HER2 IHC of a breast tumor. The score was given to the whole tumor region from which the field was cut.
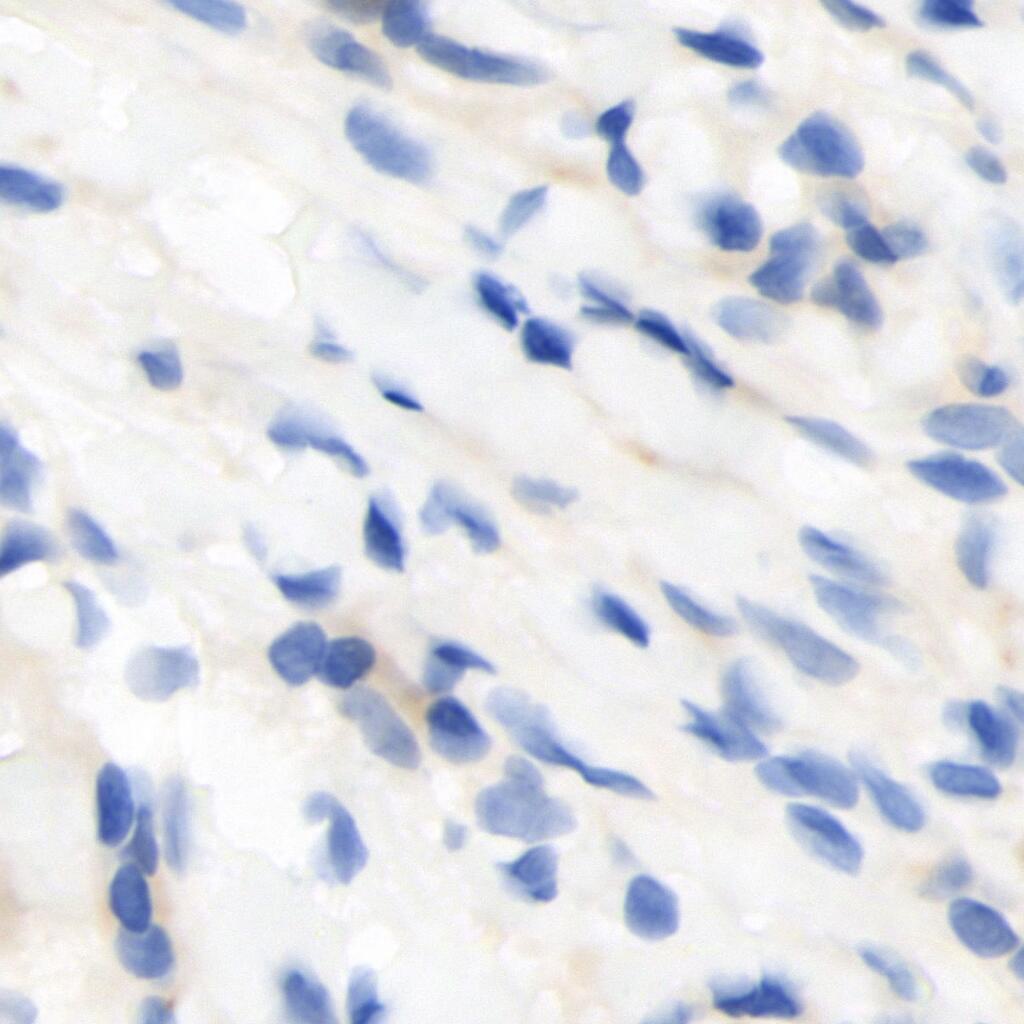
IHC score of the tumor region: 0
Interpretation: negative